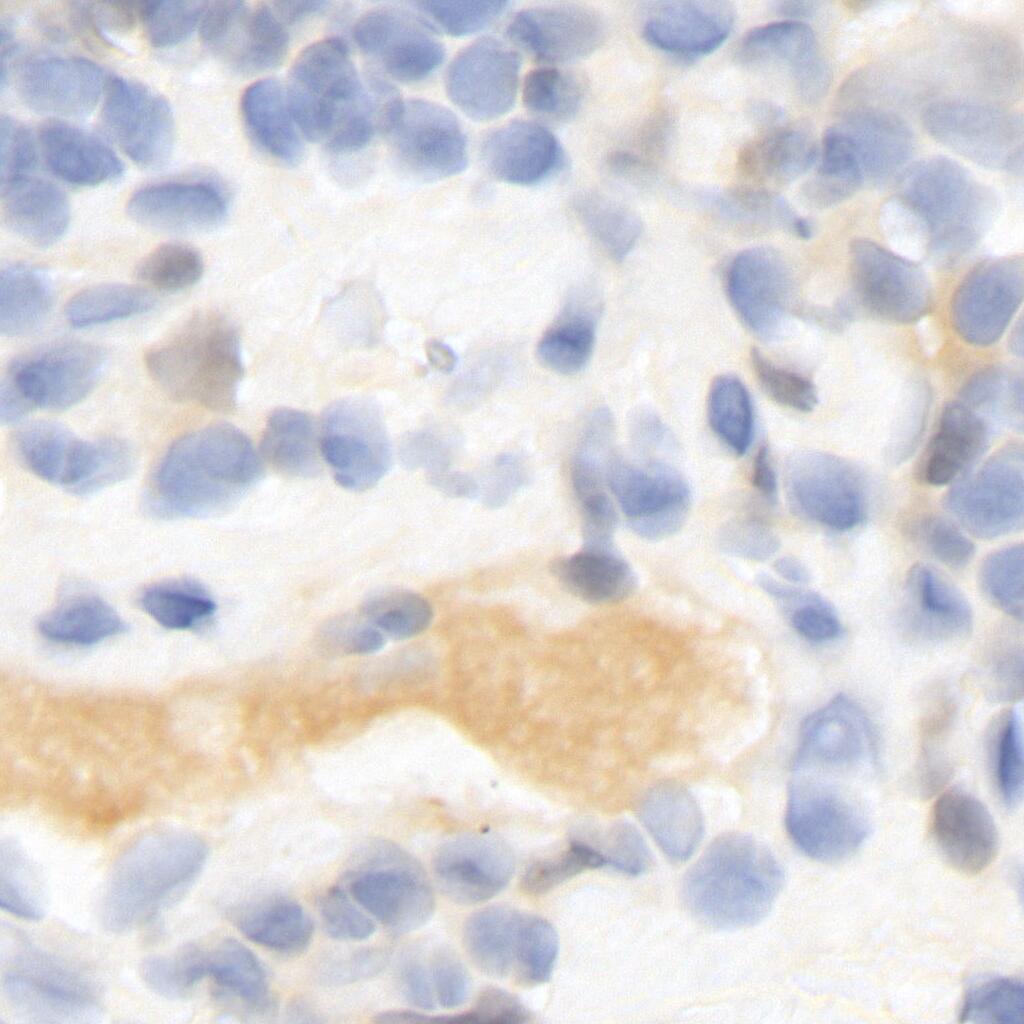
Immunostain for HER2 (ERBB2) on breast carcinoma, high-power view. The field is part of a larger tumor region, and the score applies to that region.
IHC score of the tumor region: 0
Interpretation: negative